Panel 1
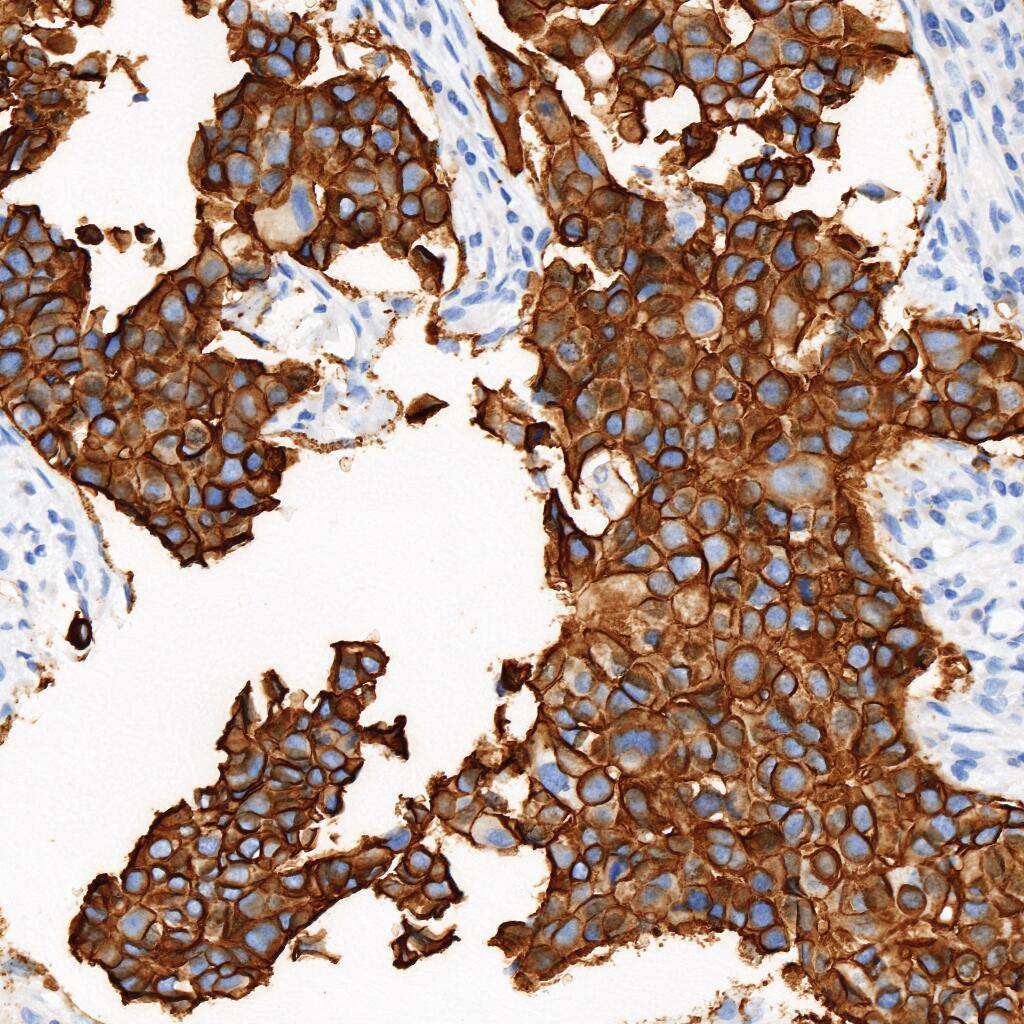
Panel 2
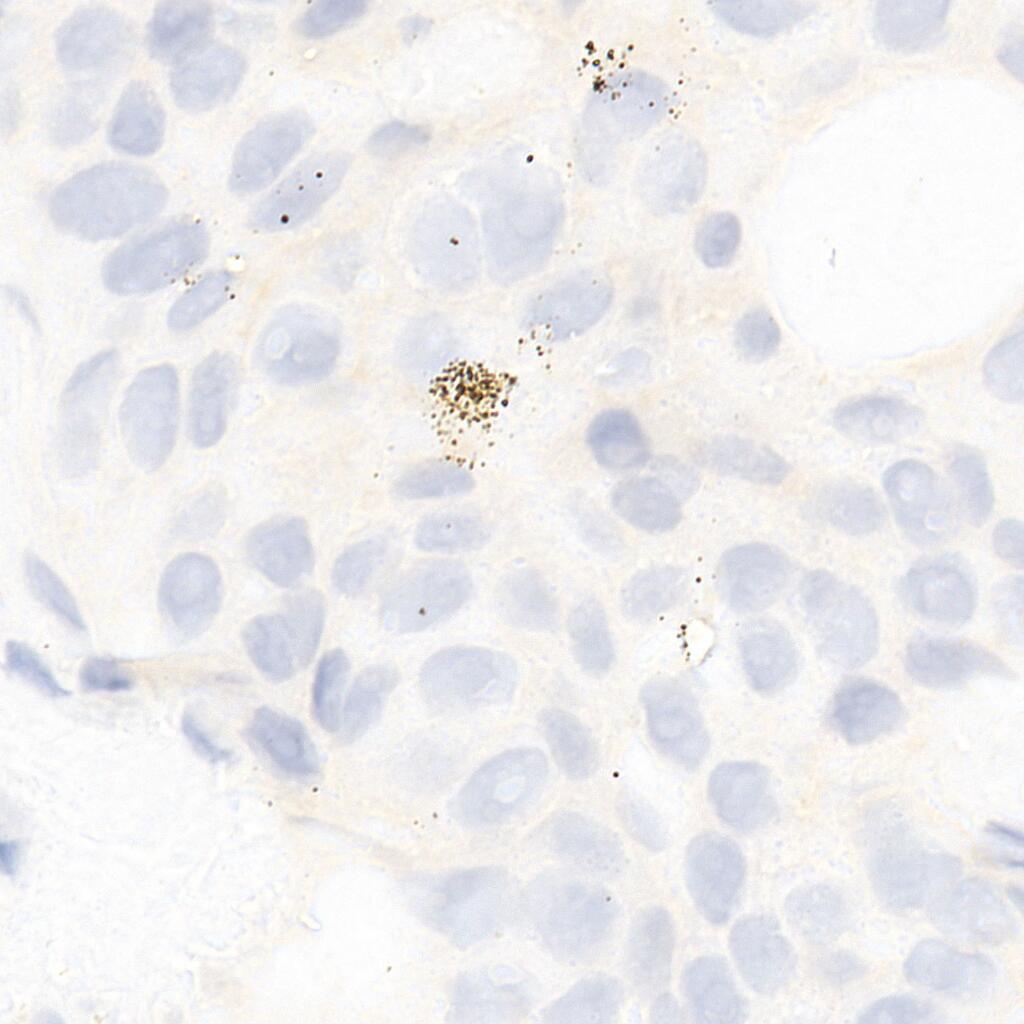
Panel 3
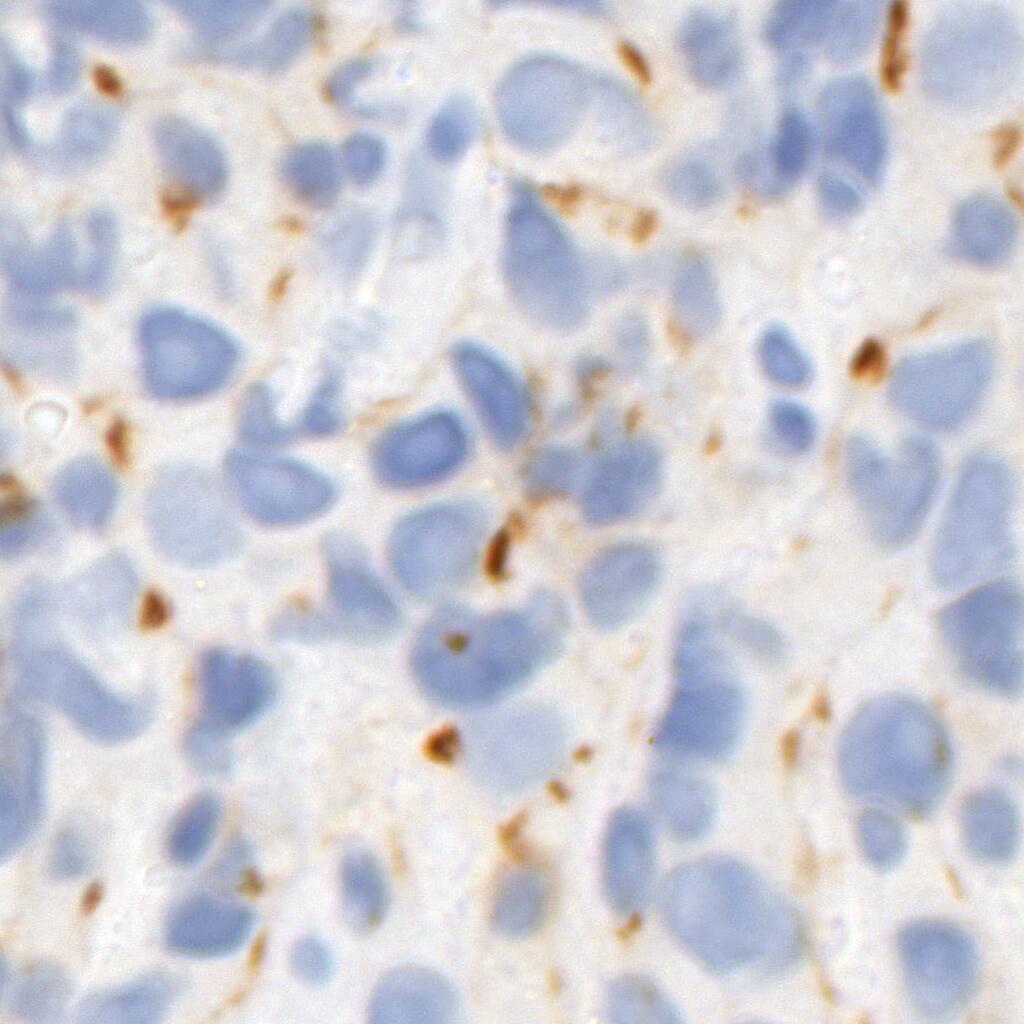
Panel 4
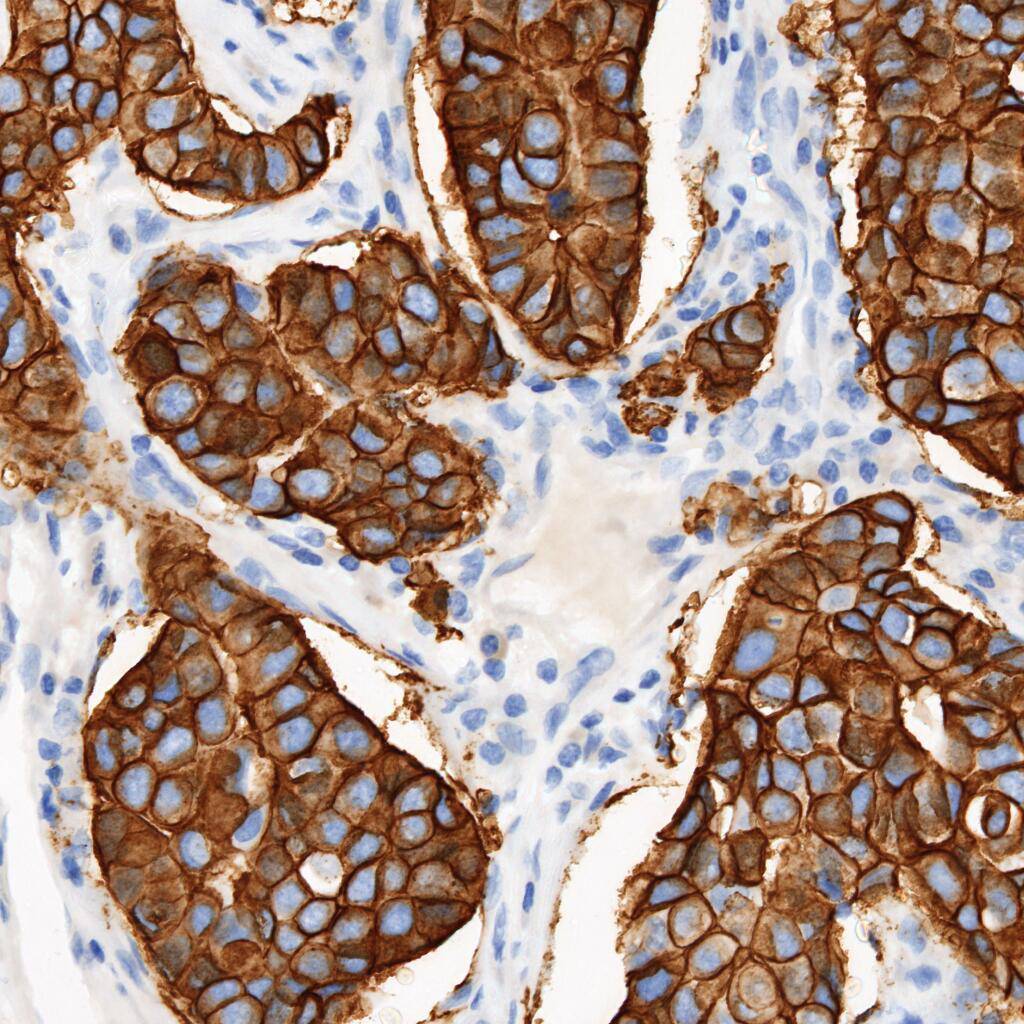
Breast cancer tissue stained for HER2.
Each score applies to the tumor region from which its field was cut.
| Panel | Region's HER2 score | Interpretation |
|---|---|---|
| 1 | 3+ | positive |
| 2 | 0 | negative |
| 3 | 1+ | negative |
| 4 | 3+ | positive |